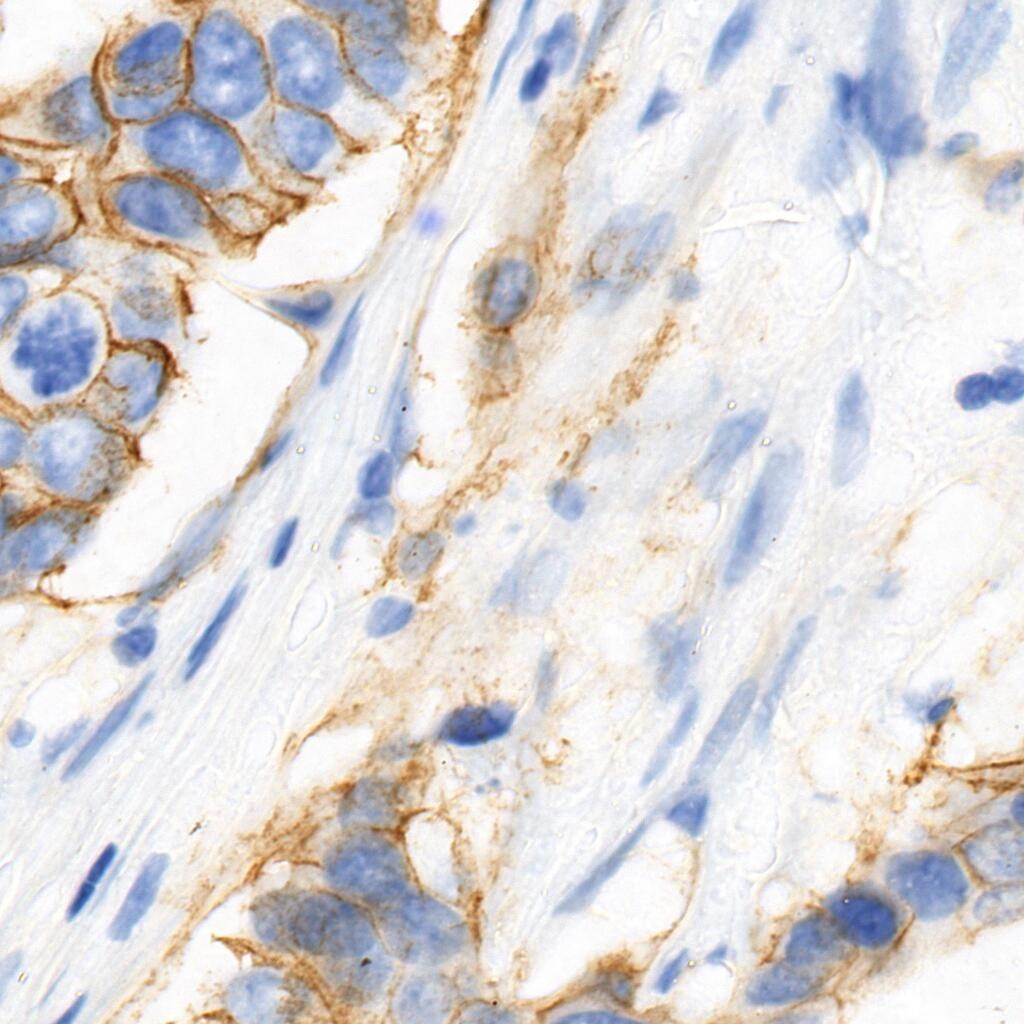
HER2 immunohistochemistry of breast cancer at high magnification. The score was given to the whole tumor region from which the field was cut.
Region's HER2 IHC score: 2+
Interpretation: equivocal. In situ hybridization is needed.